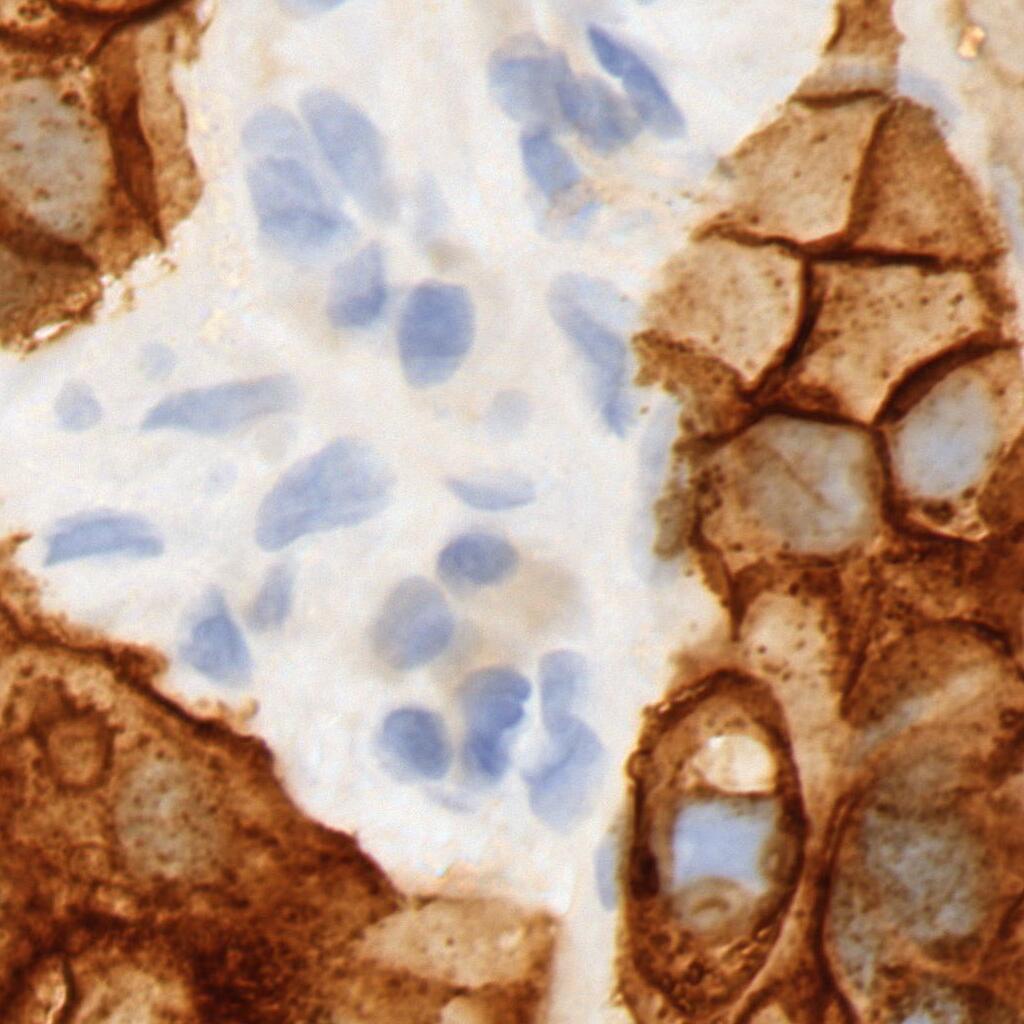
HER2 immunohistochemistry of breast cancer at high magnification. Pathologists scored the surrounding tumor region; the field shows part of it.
The region scores 3+, a score defined as strong, complete circumferential membrane staining in more than 10% of tumor cells. The result is positive.